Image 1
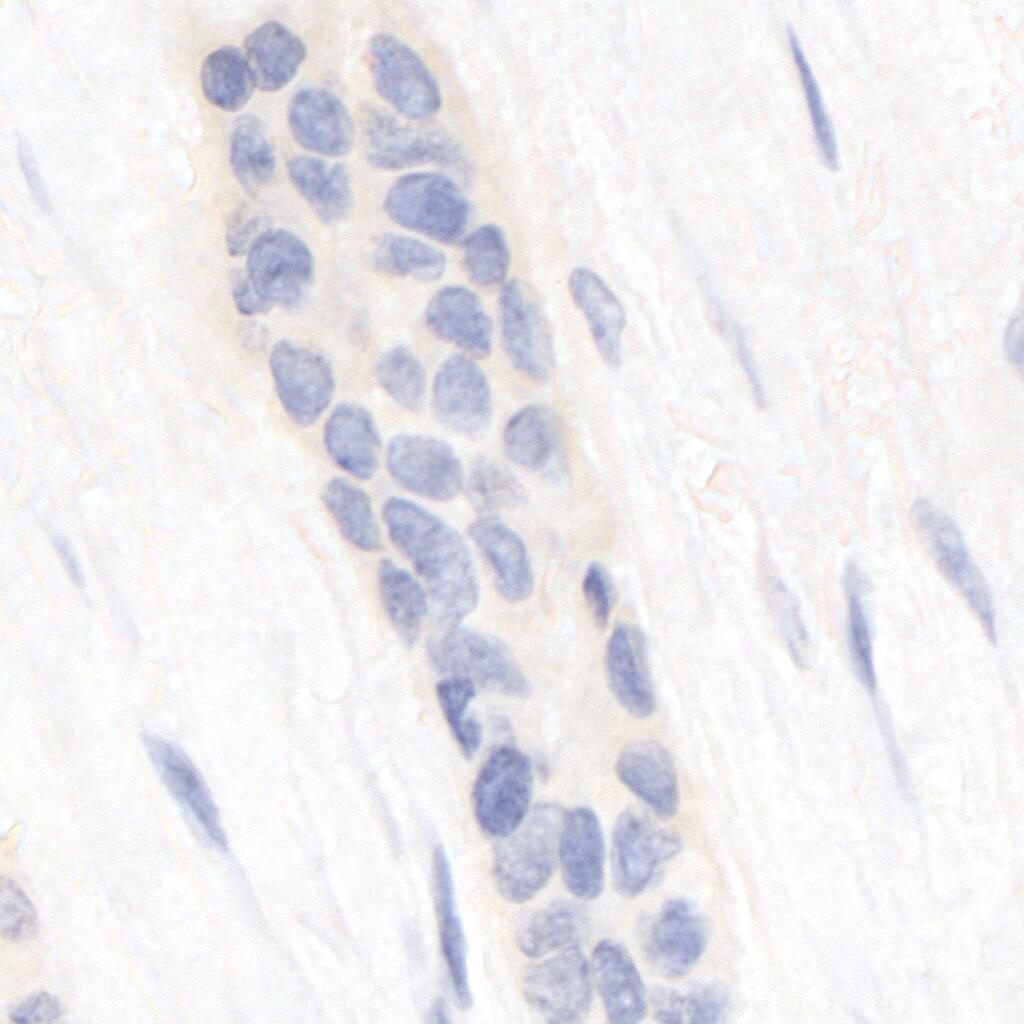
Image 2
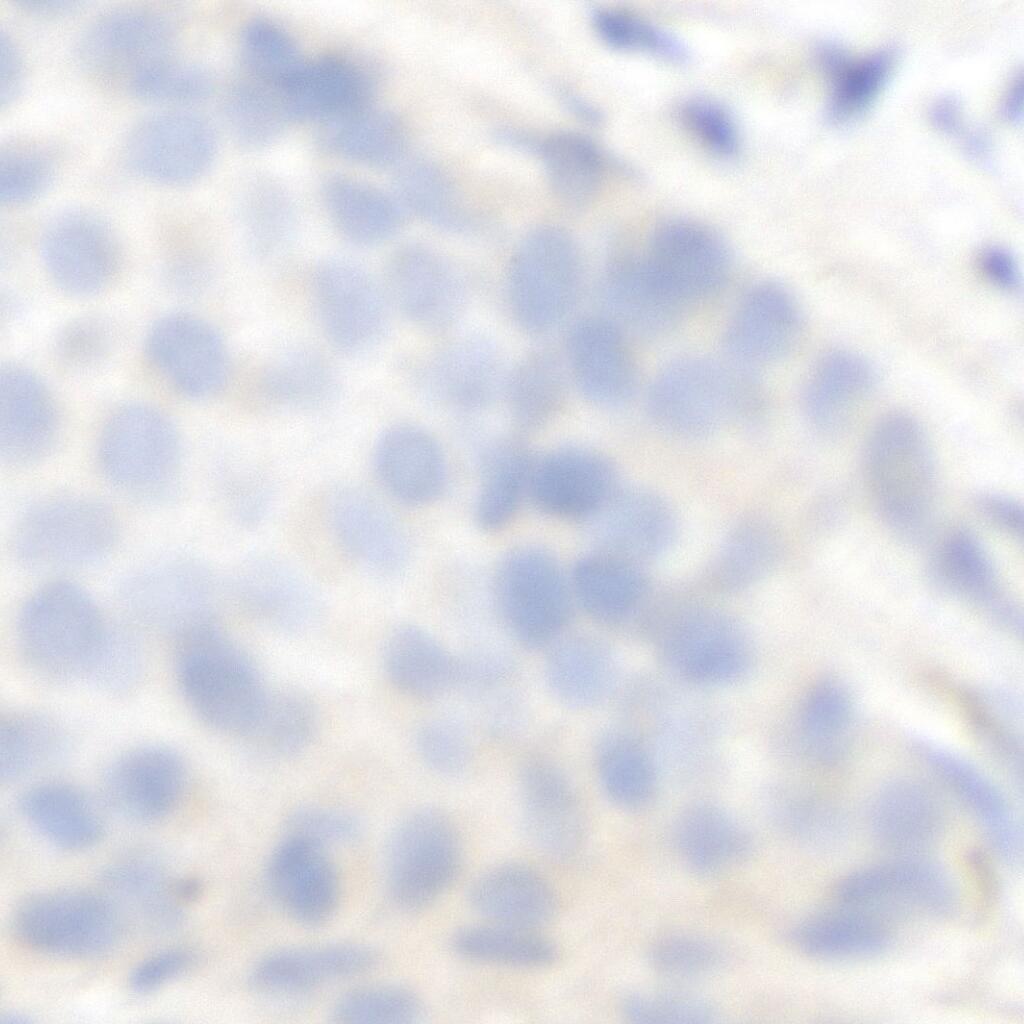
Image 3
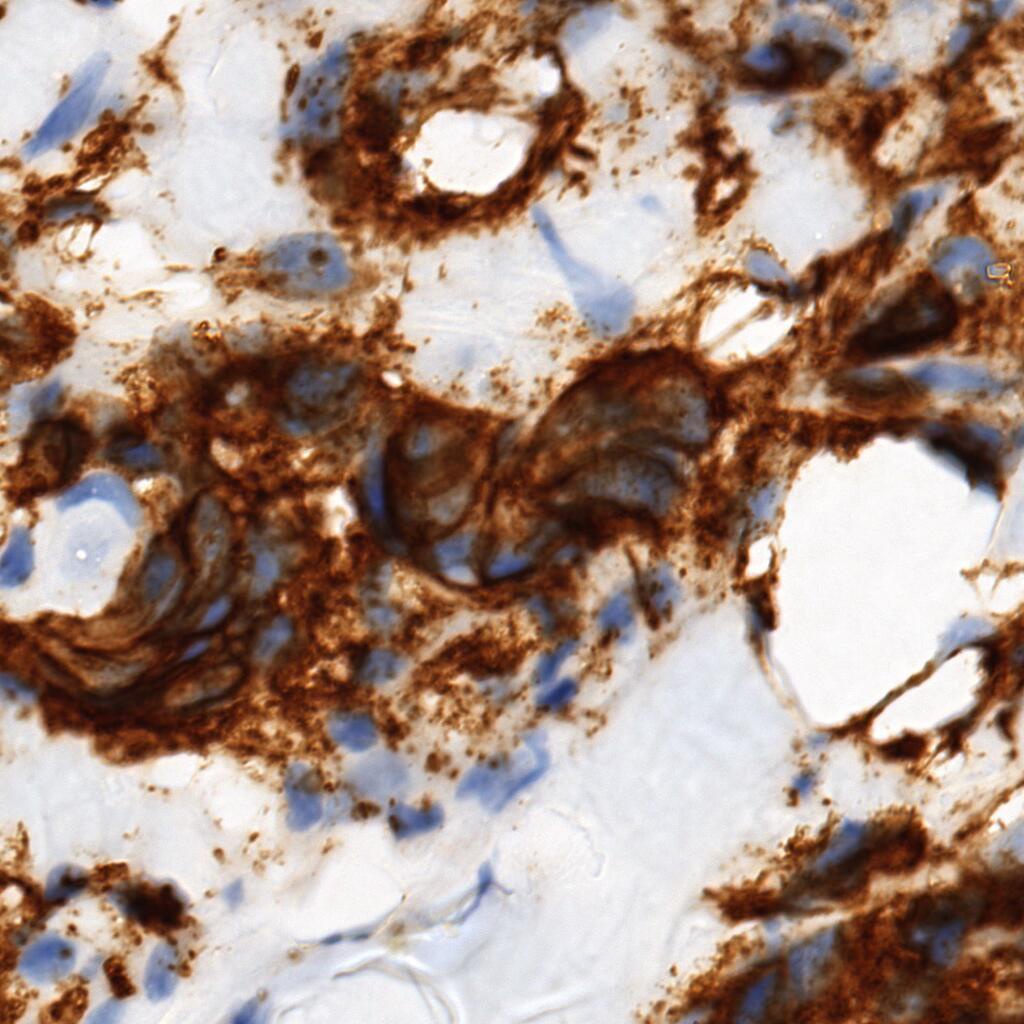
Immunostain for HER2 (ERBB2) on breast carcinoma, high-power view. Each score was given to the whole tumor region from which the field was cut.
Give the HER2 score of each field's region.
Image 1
Region's HER2 IHC score: 0 (negative).
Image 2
The region is negative for HER2 by immunohistochemistry (score 0).
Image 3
The region scores 3+, a score defined as strong, complete circumferential membrane staining in more than 10% of tumor cells. The result is positive.